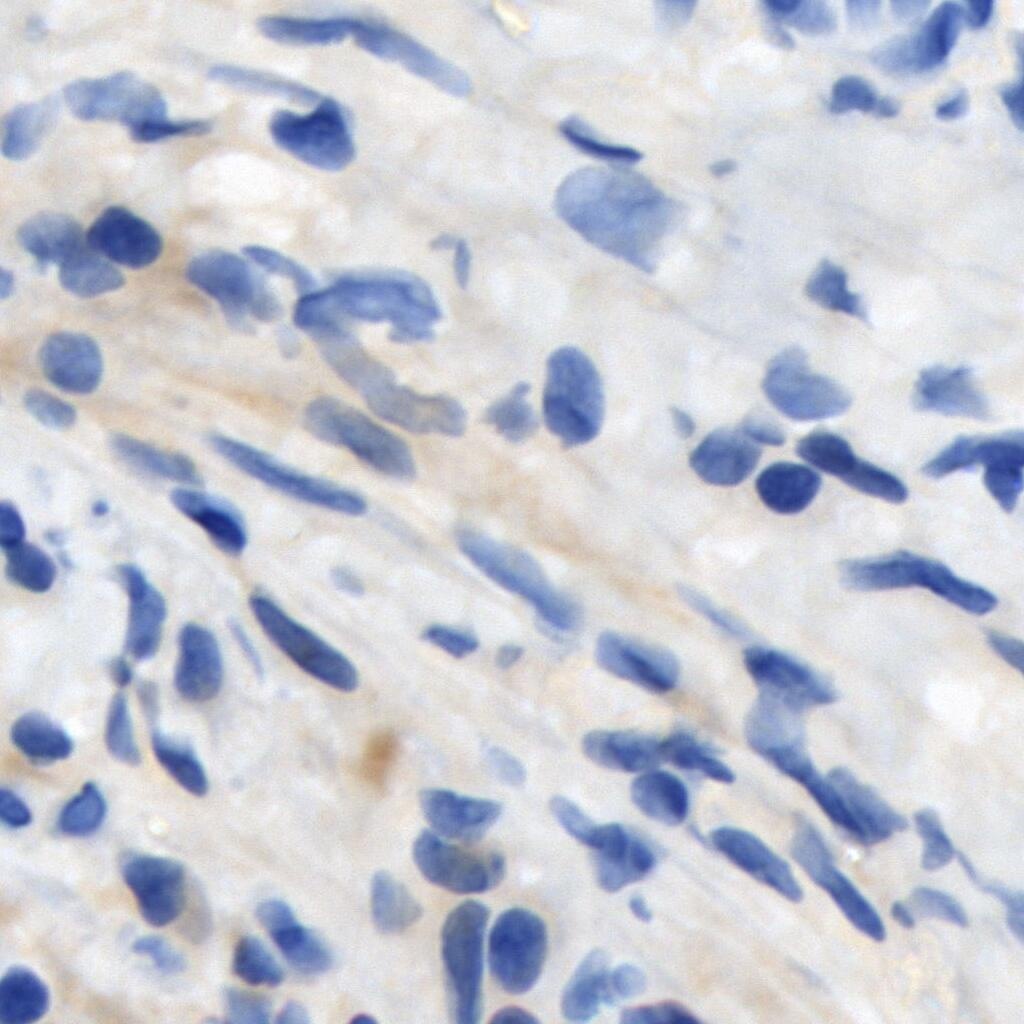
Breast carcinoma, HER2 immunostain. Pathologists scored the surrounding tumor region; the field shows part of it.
The region is negative for HER2 by immunohistochemistry (score 0).